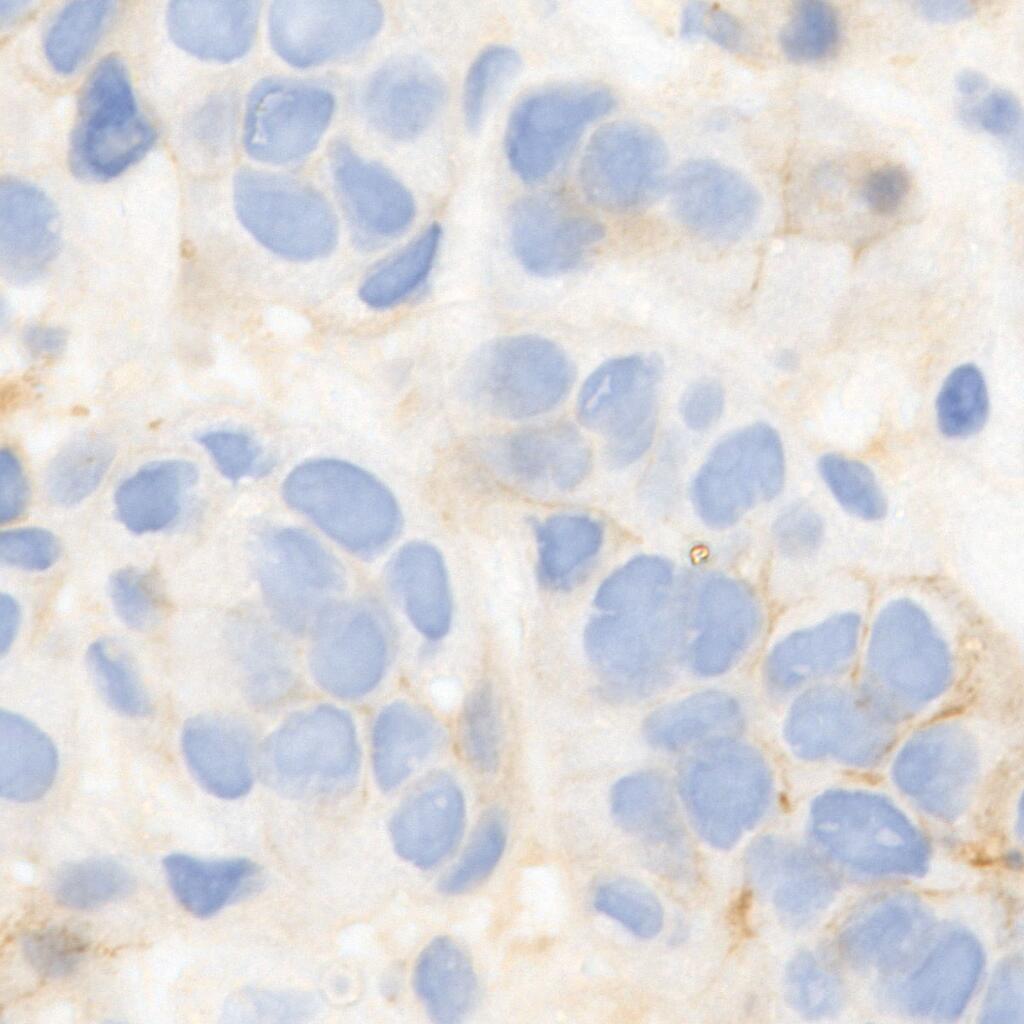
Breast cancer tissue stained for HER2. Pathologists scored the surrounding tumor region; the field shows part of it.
The region scores 1+, which is negative.